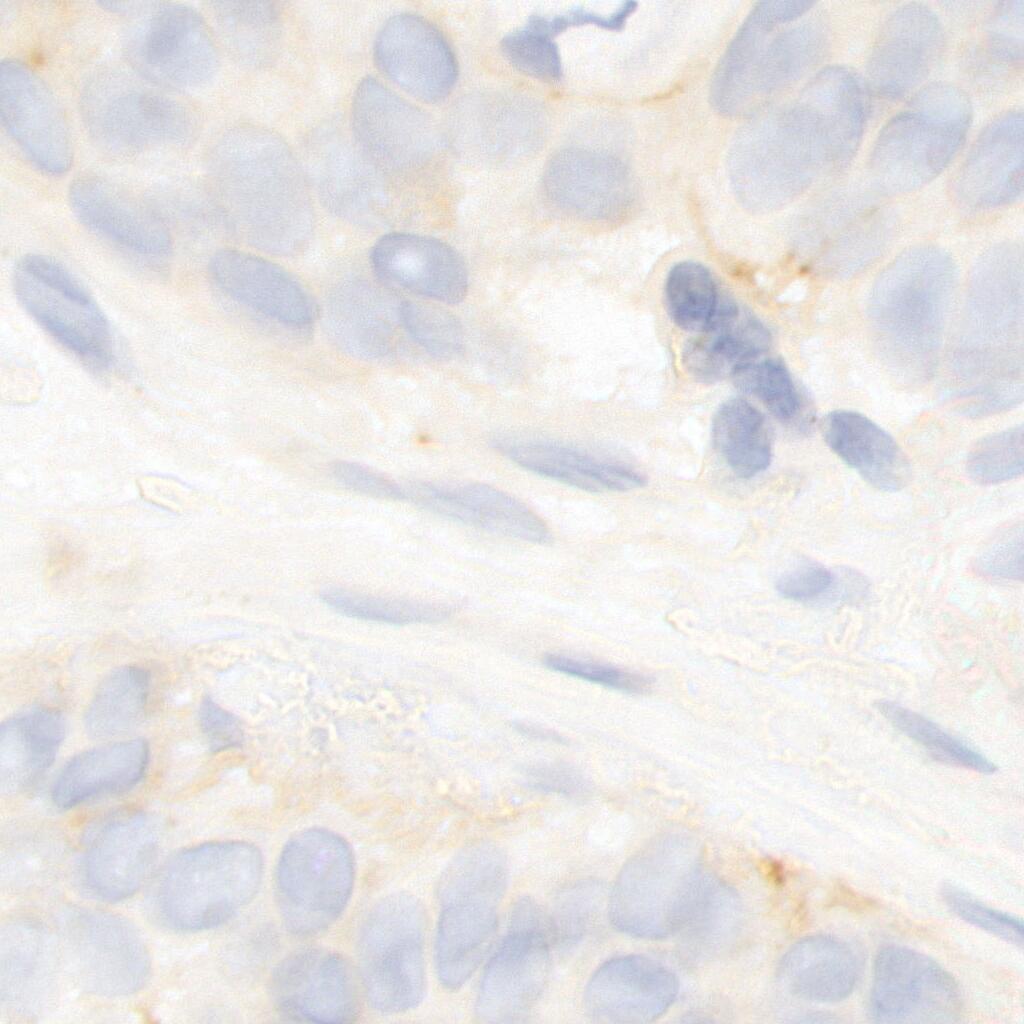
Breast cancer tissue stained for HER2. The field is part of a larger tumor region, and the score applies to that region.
IHC score of the tumor region: 0
Interpretation: negative